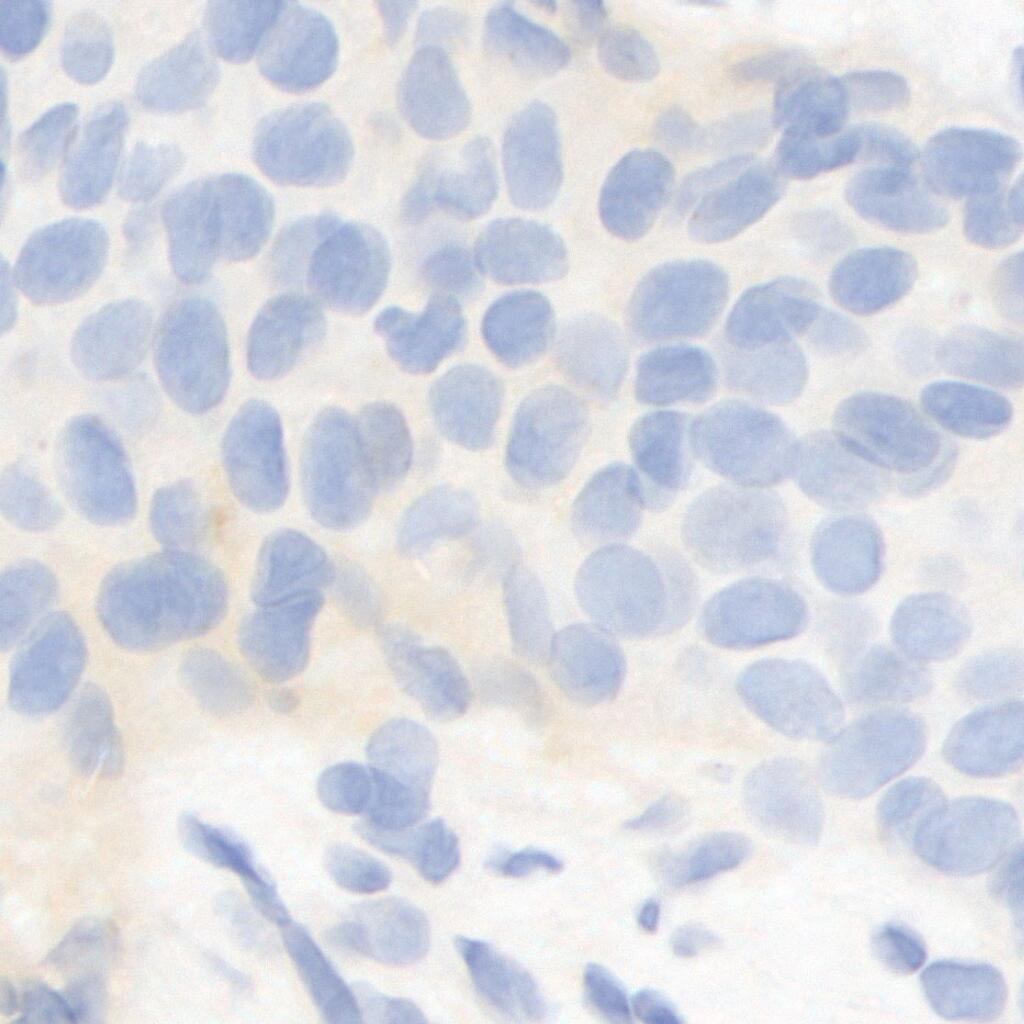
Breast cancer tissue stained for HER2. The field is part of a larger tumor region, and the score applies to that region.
IHC score of the tumor region: 0
Interpretation: negative